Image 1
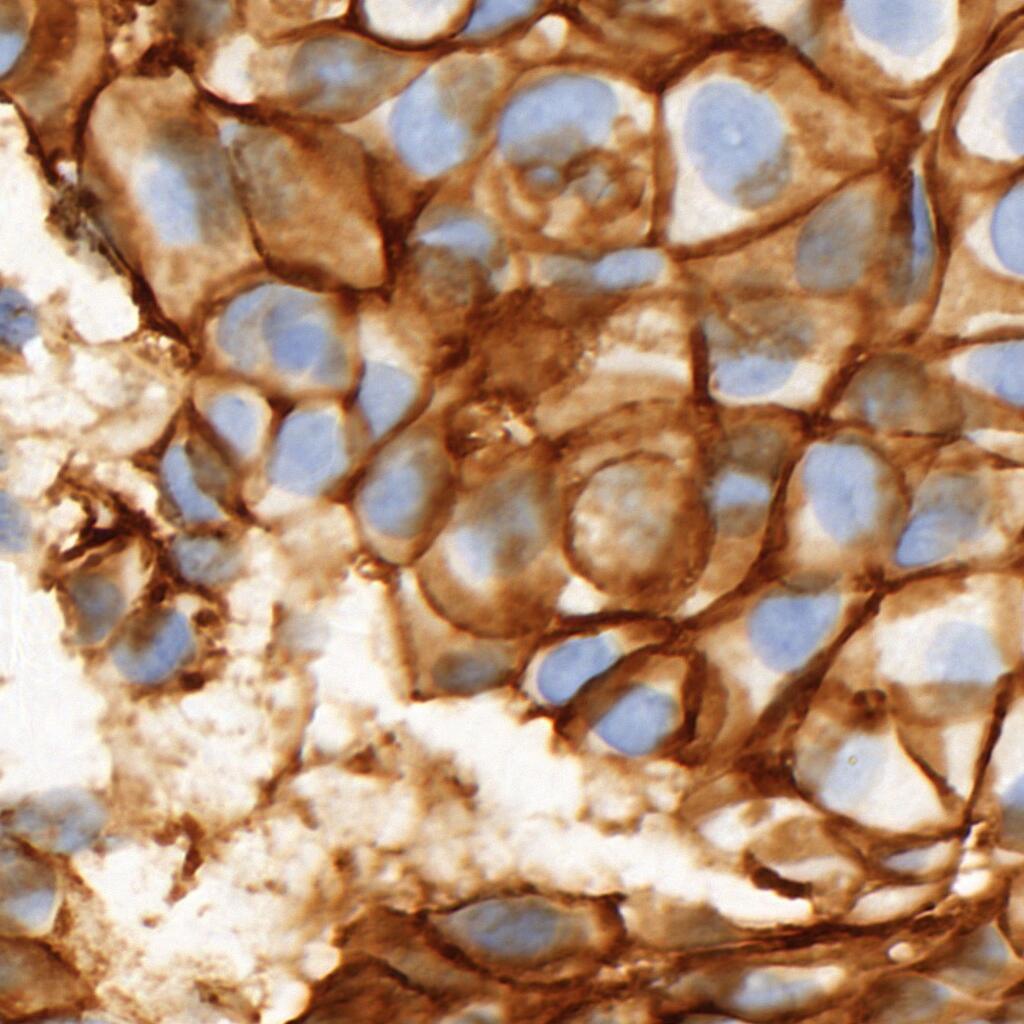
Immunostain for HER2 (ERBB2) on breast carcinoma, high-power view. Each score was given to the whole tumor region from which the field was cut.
{"region_her2_score": "3+", "interpretation": "positive"}
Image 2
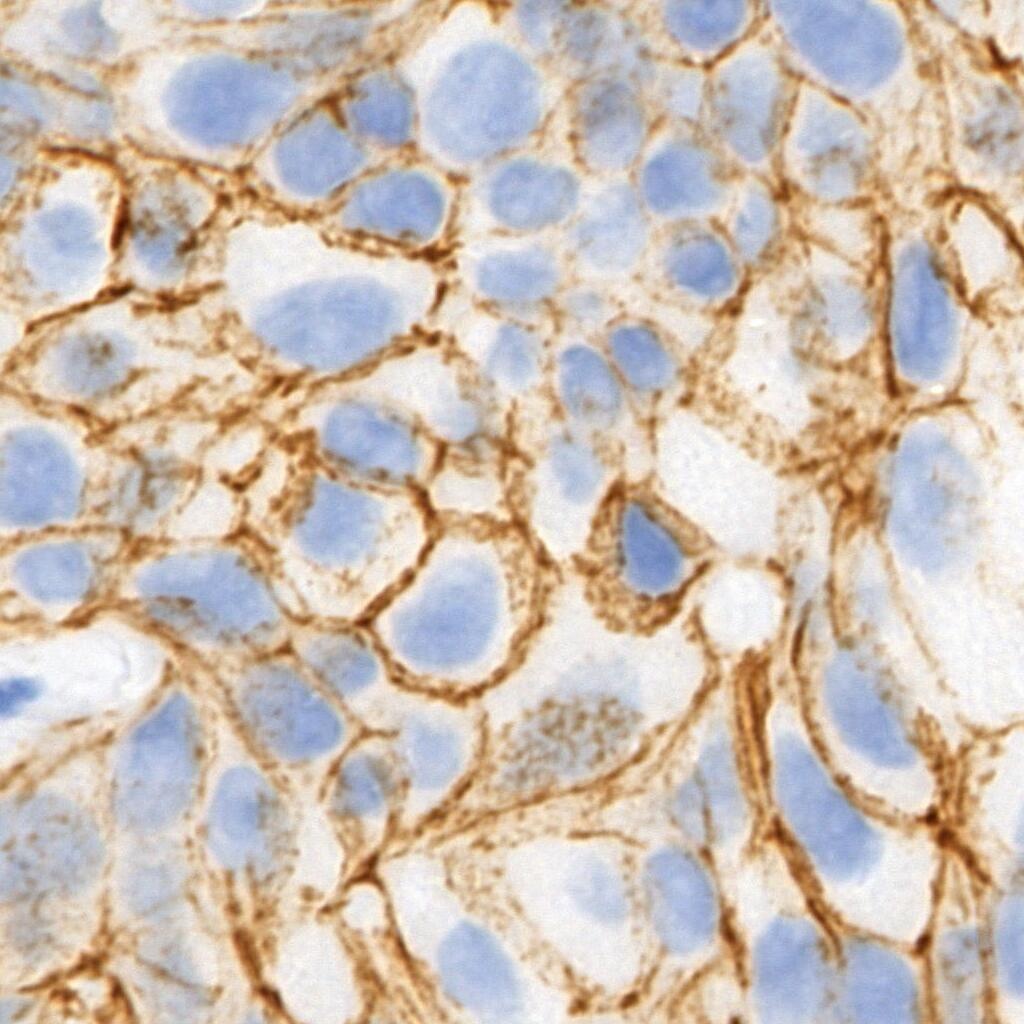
{"region_her2_score": "2+", "interpretation": "equivocal"}
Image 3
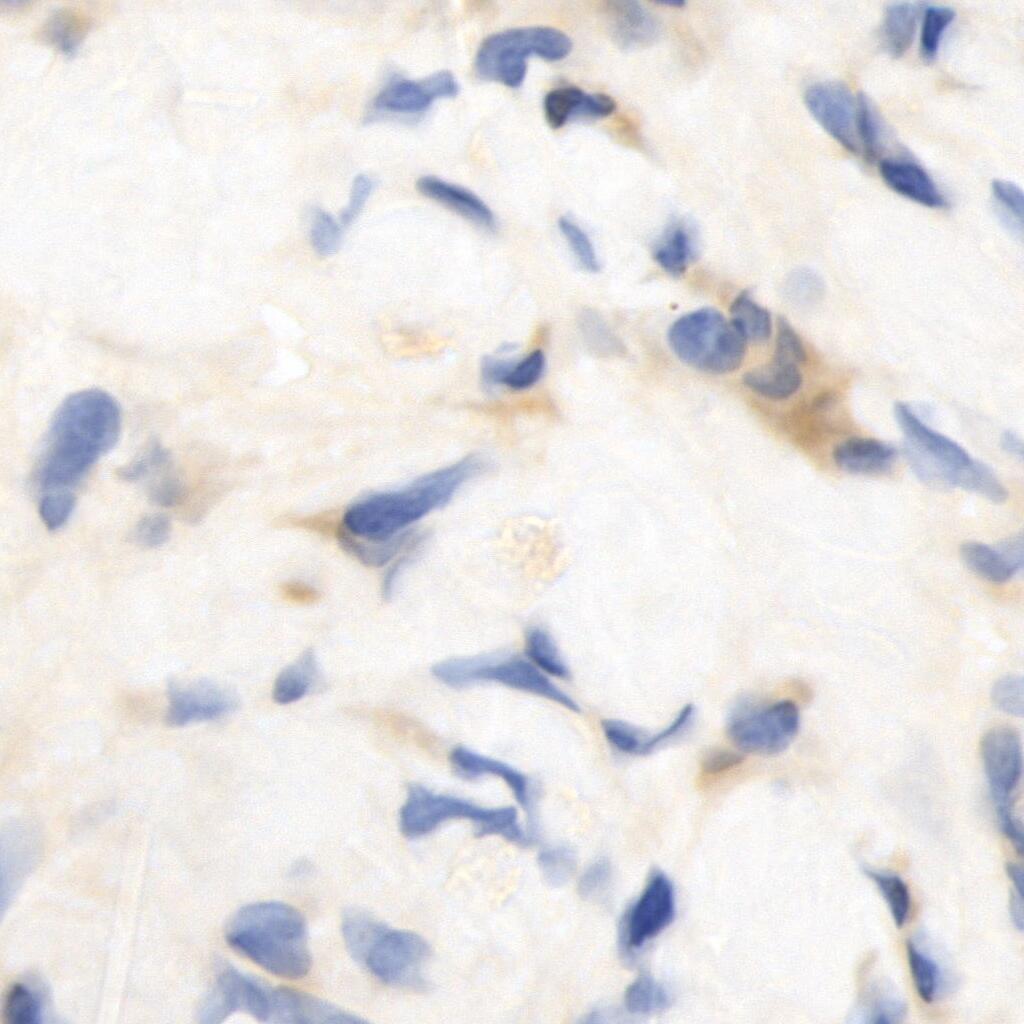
{"region_her2_score": "0", "interpretation": "negative"}